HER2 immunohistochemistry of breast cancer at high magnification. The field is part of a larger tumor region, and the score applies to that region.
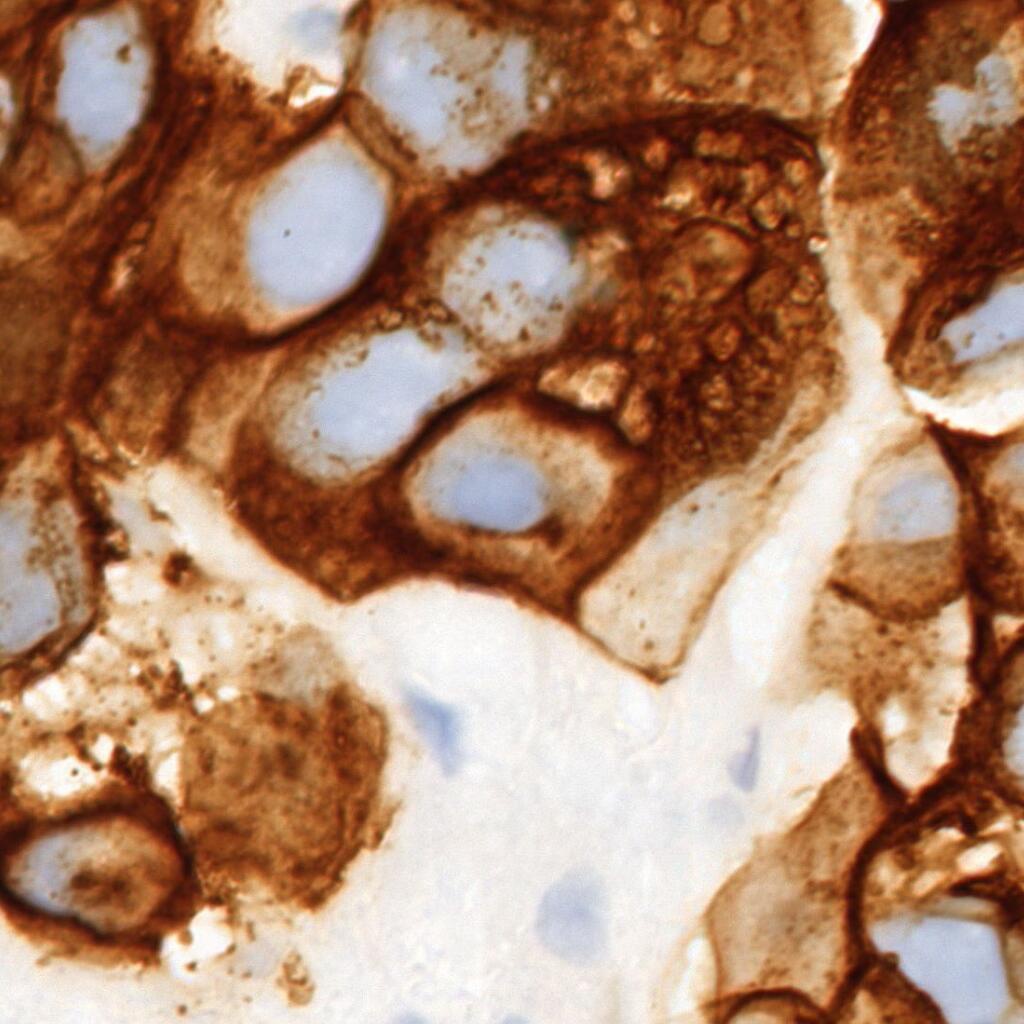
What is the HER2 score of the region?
The region scores 3+, a score defined as strong, complete circumferential membrane staining in more than 10% of tumor cells. The result is positive.